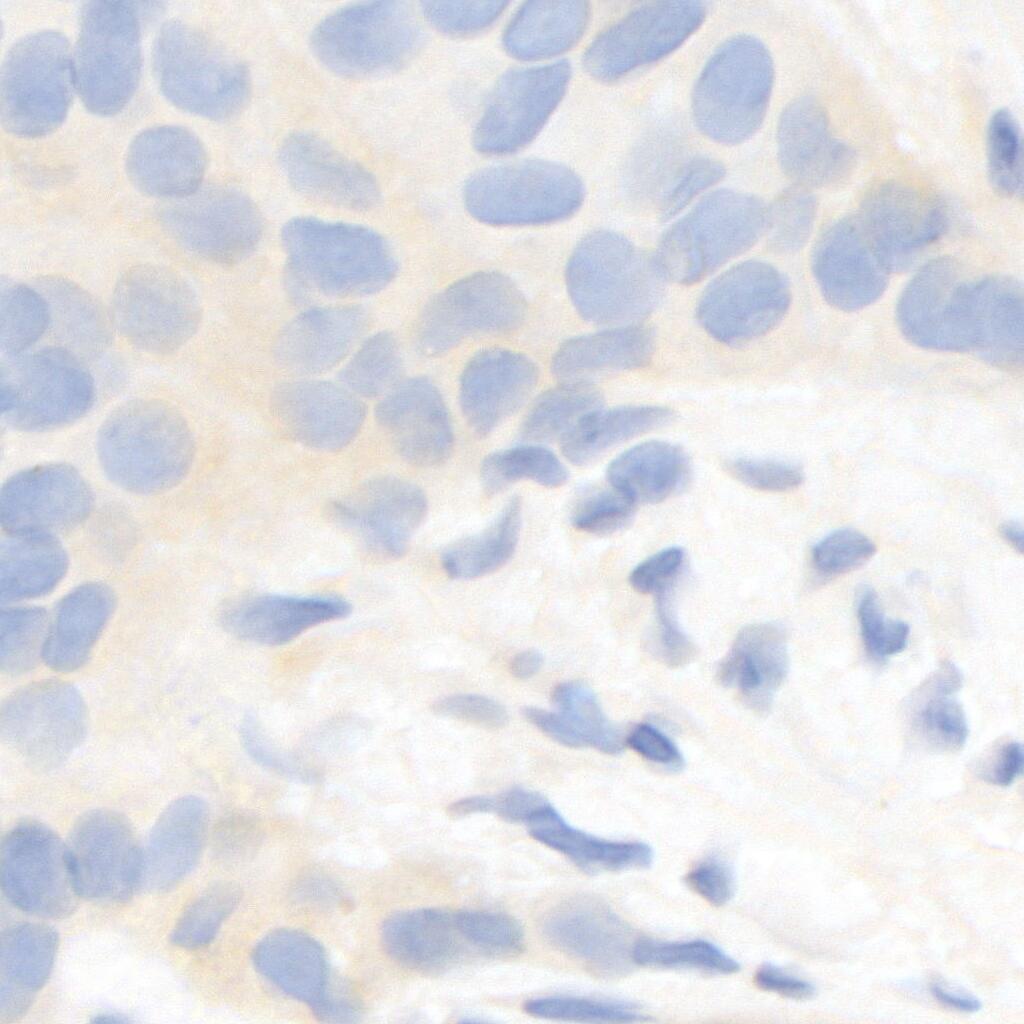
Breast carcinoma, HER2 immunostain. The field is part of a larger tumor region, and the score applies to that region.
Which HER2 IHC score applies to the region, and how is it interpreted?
The region is negative for HER2 by immunohistochemistry (score 0).